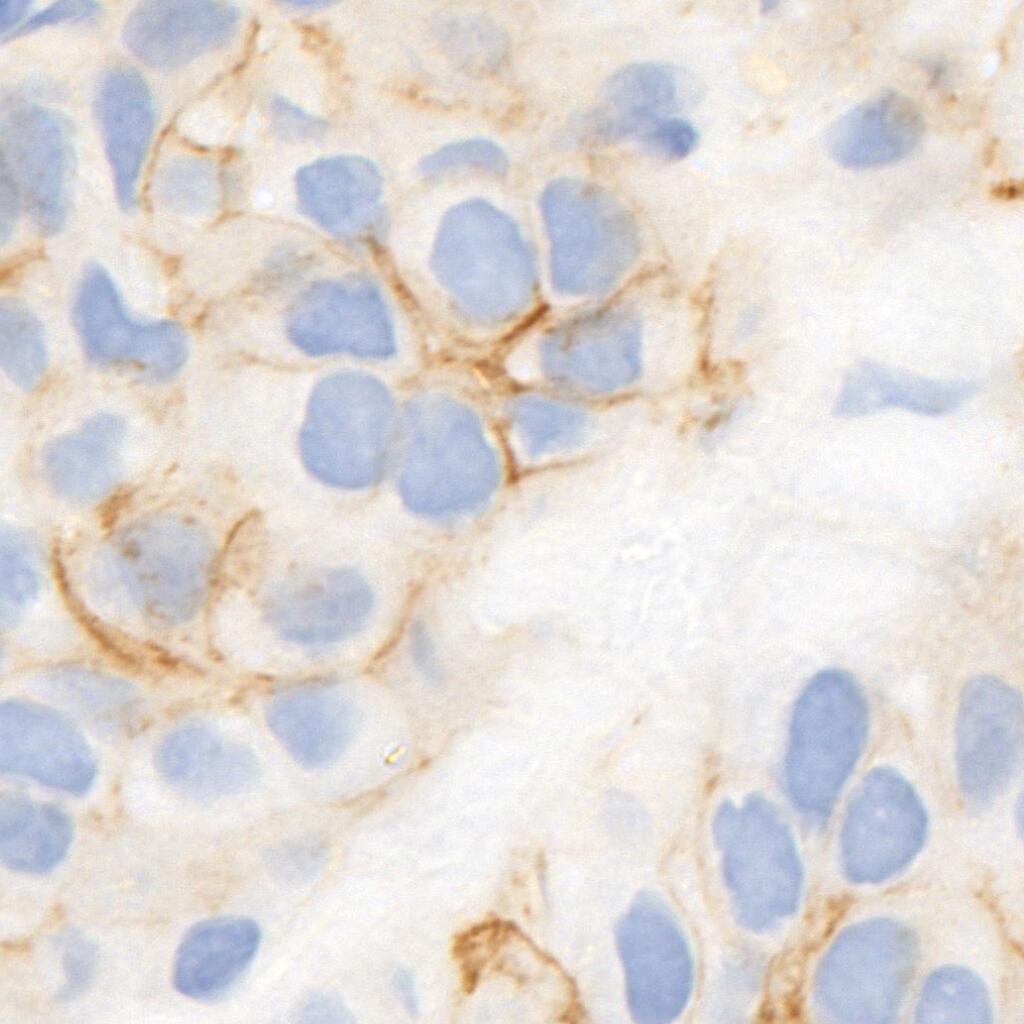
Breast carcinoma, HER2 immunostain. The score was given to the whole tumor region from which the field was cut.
IHC score of the tumor region: 1+
Interpretation: negative